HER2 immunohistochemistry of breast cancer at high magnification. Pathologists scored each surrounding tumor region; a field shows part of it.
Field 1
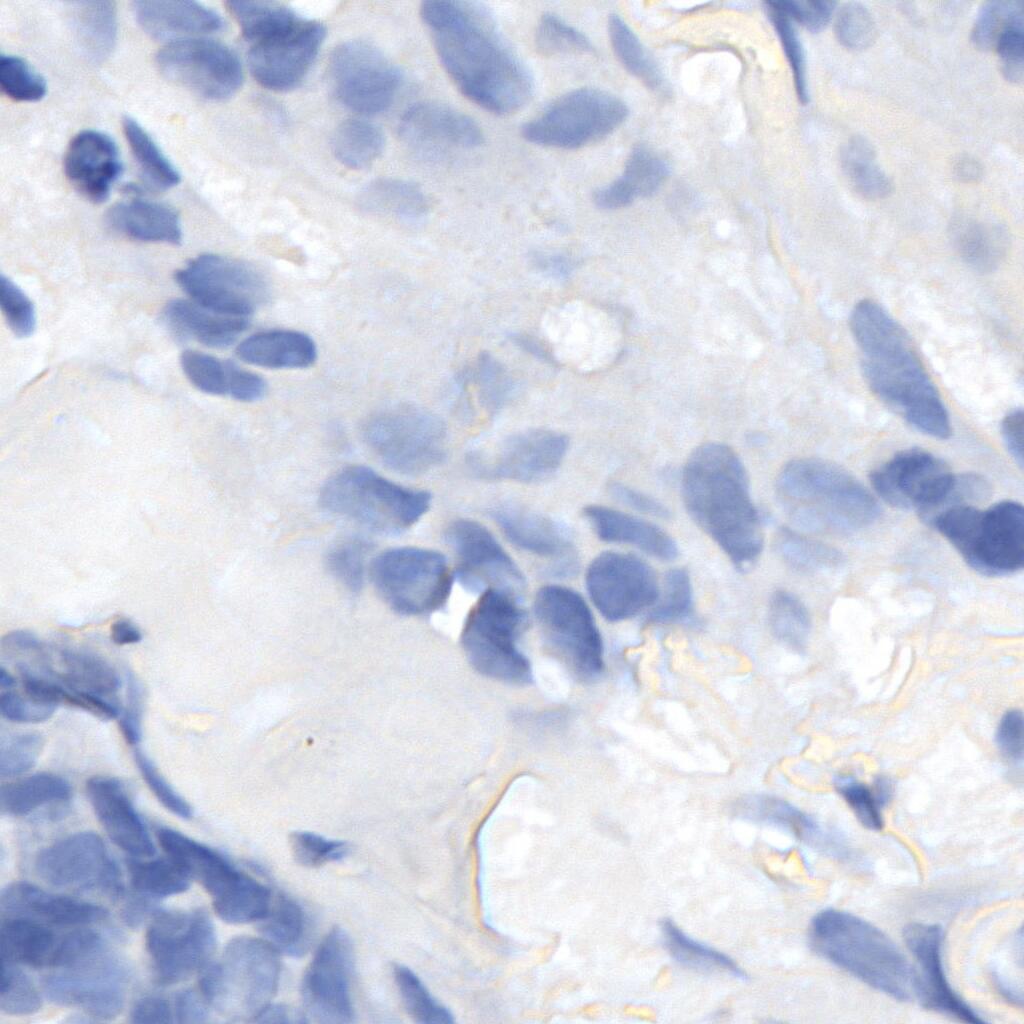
The region scores 0, which is negative.
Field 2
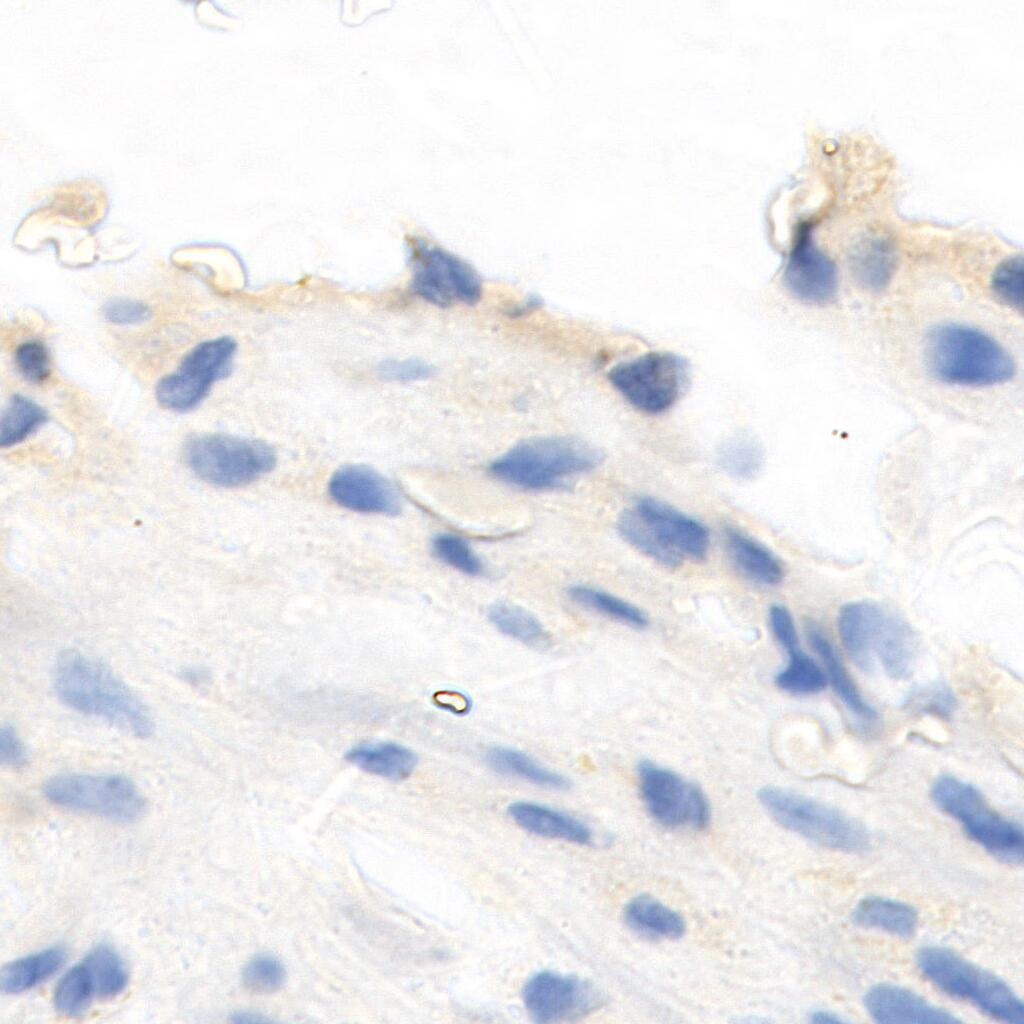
IHC score of the tumor region: 0, negative.
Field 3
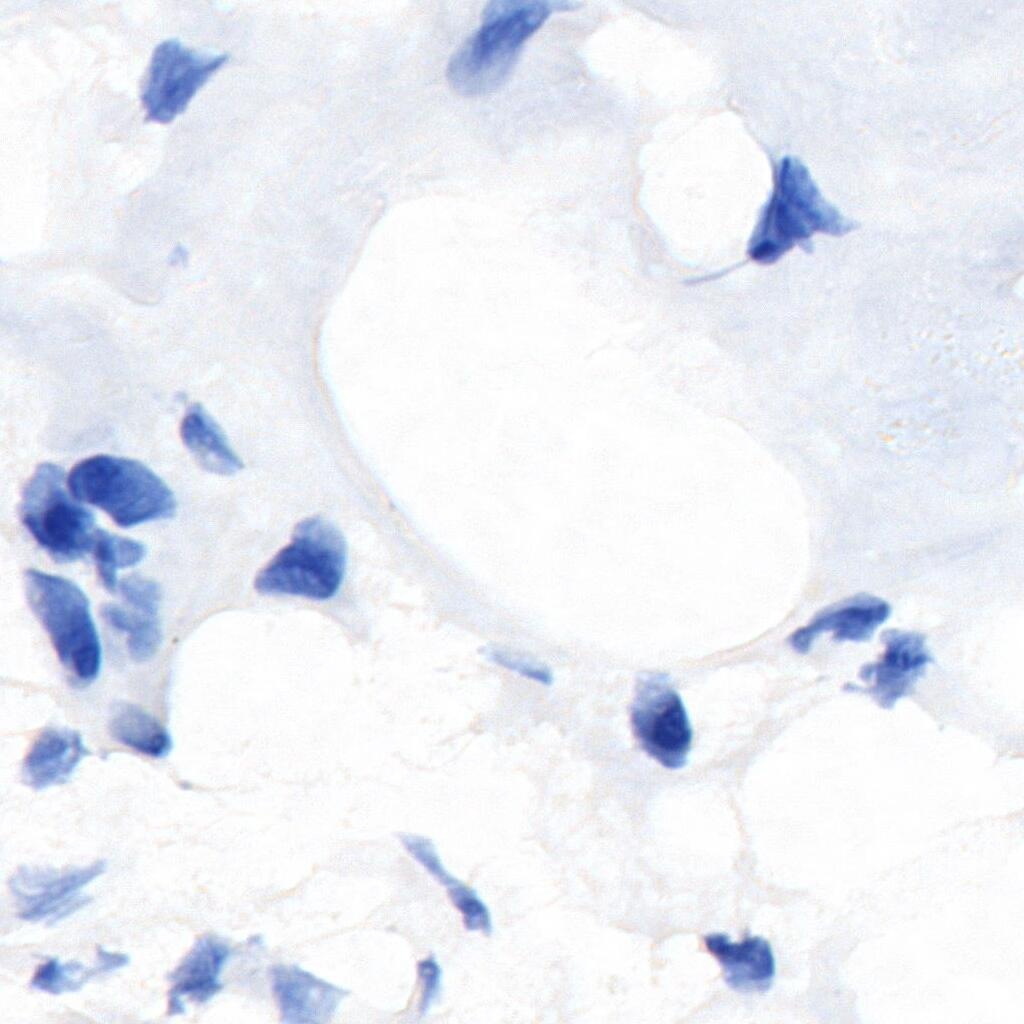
Region's HER2 IHC score: 0 (negative).
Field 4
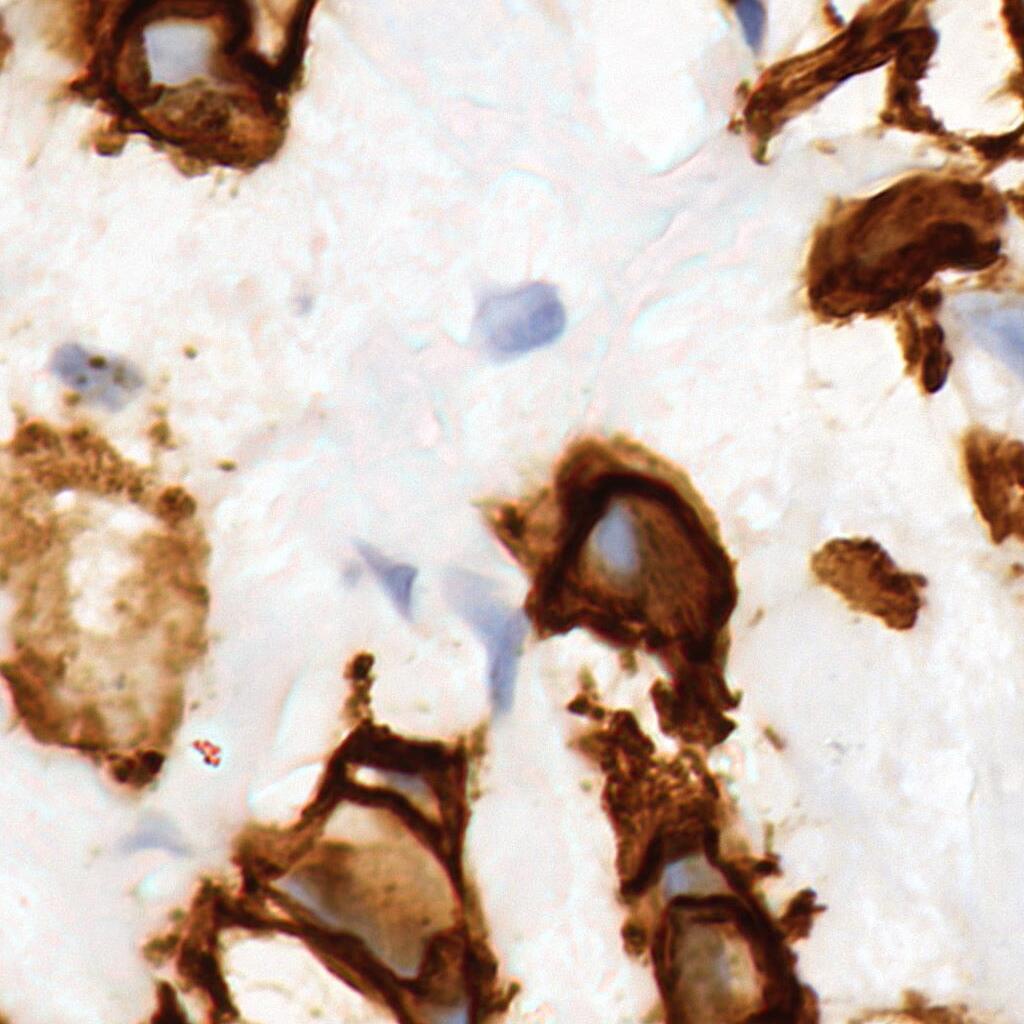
IHC score of the tumor region: 3+, positive.